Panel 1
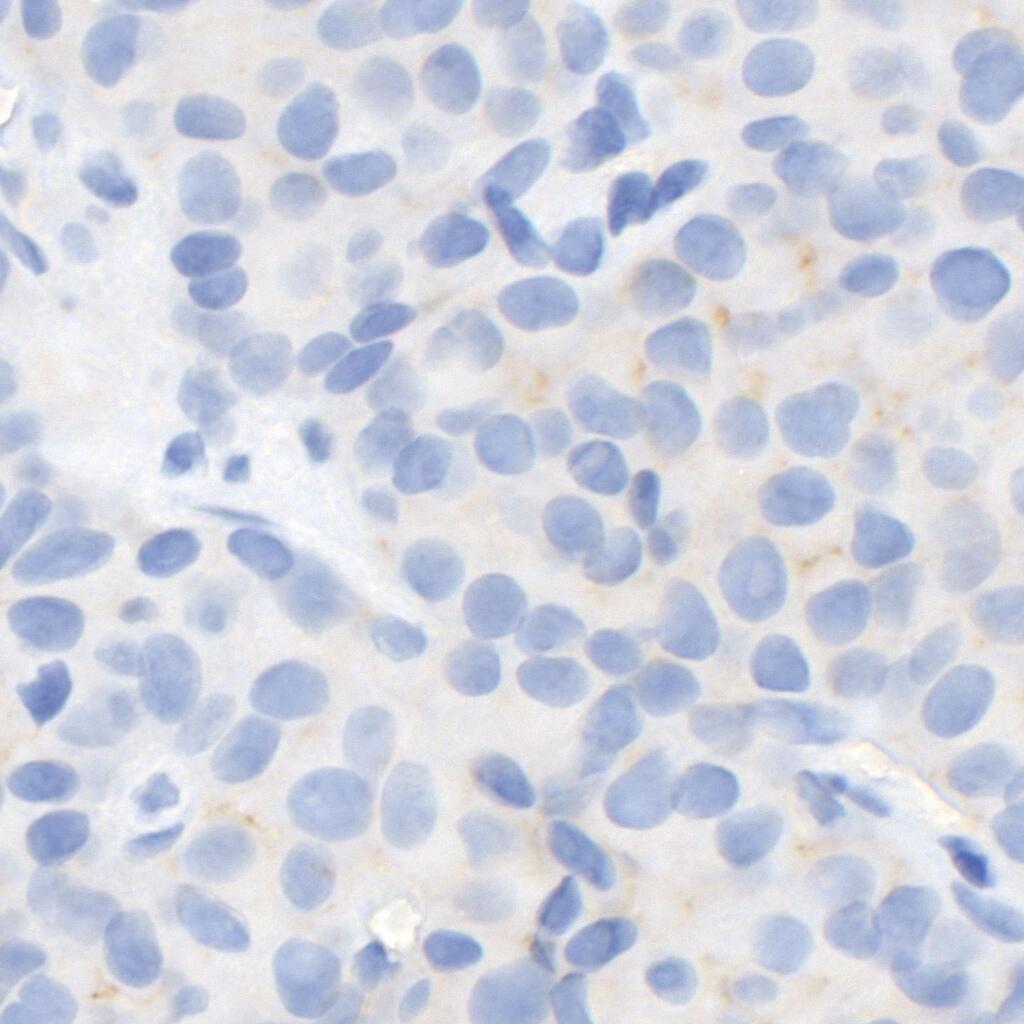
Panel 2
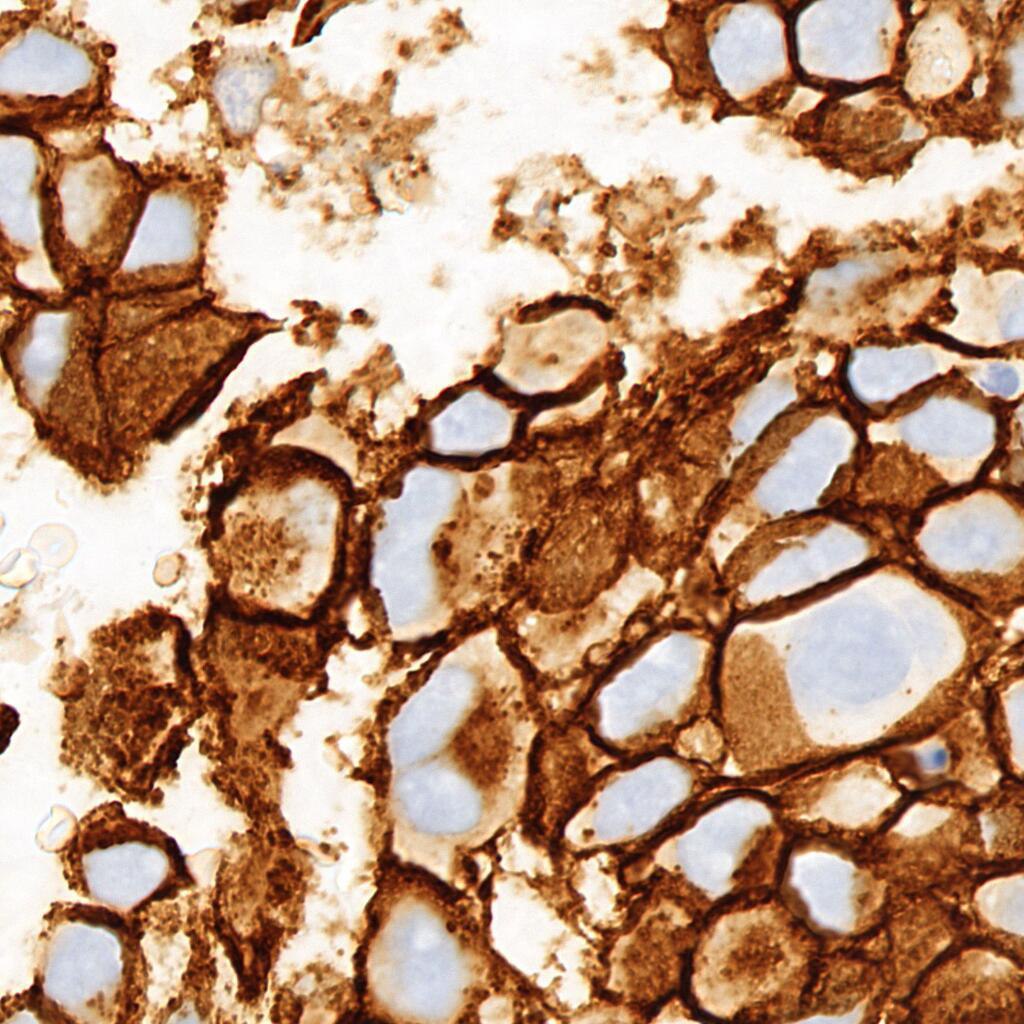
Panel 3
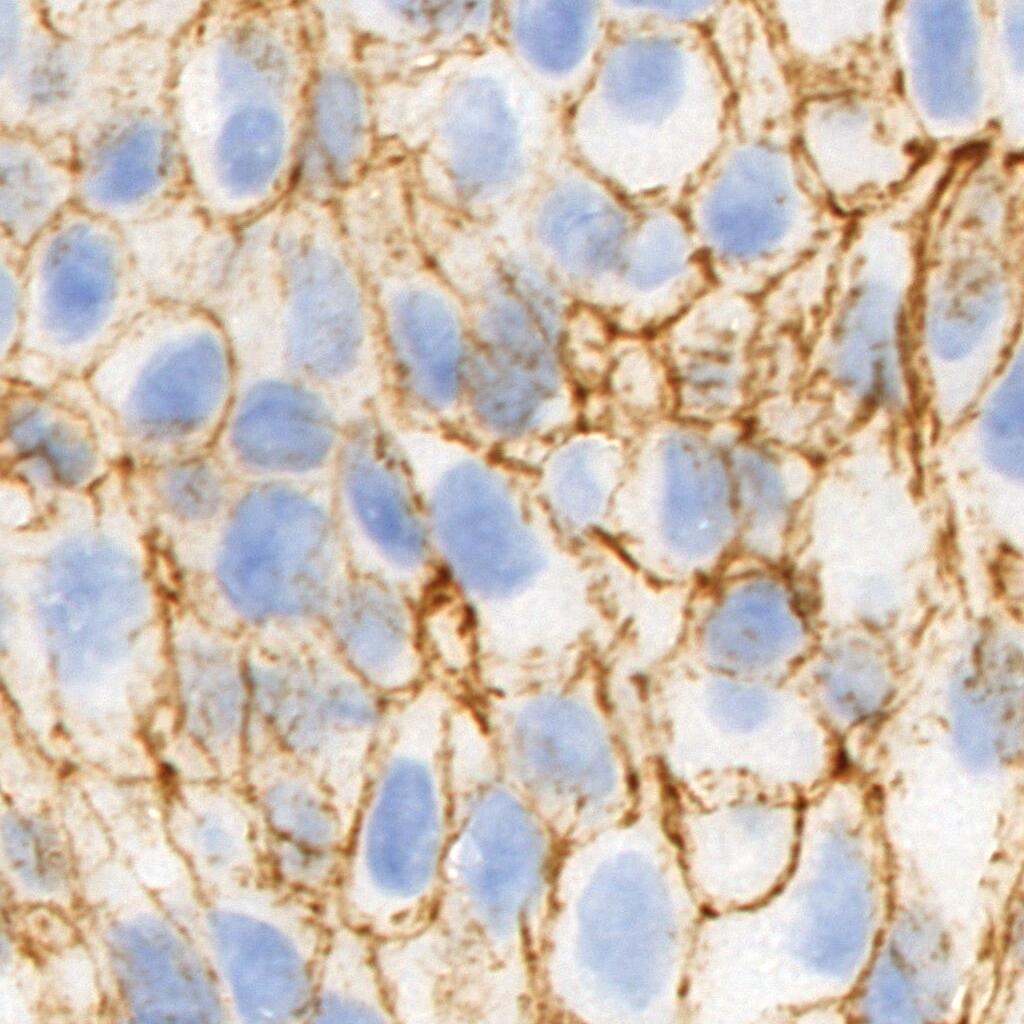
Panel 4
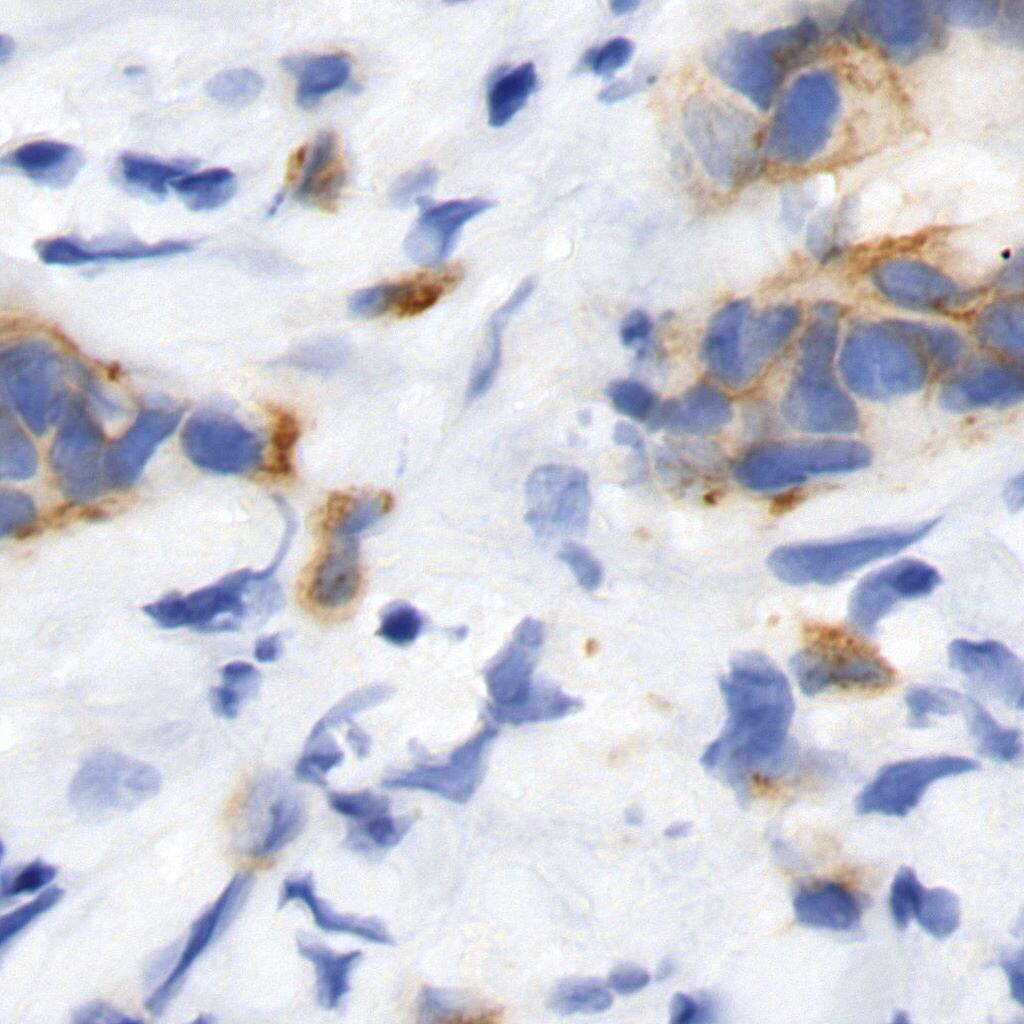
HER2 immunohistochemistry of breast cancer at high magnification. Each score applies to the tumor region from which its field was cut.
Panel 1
Region's HER2 IHC score: 0
Interpretation: negative
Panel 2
HER2 score of the region: 3+
Interpretation: positive
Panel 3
IHC score of the tumor region: 2+
Interpretation: equivocal
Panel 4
IHC score of the tumor region: 1+
Interpretation: negative